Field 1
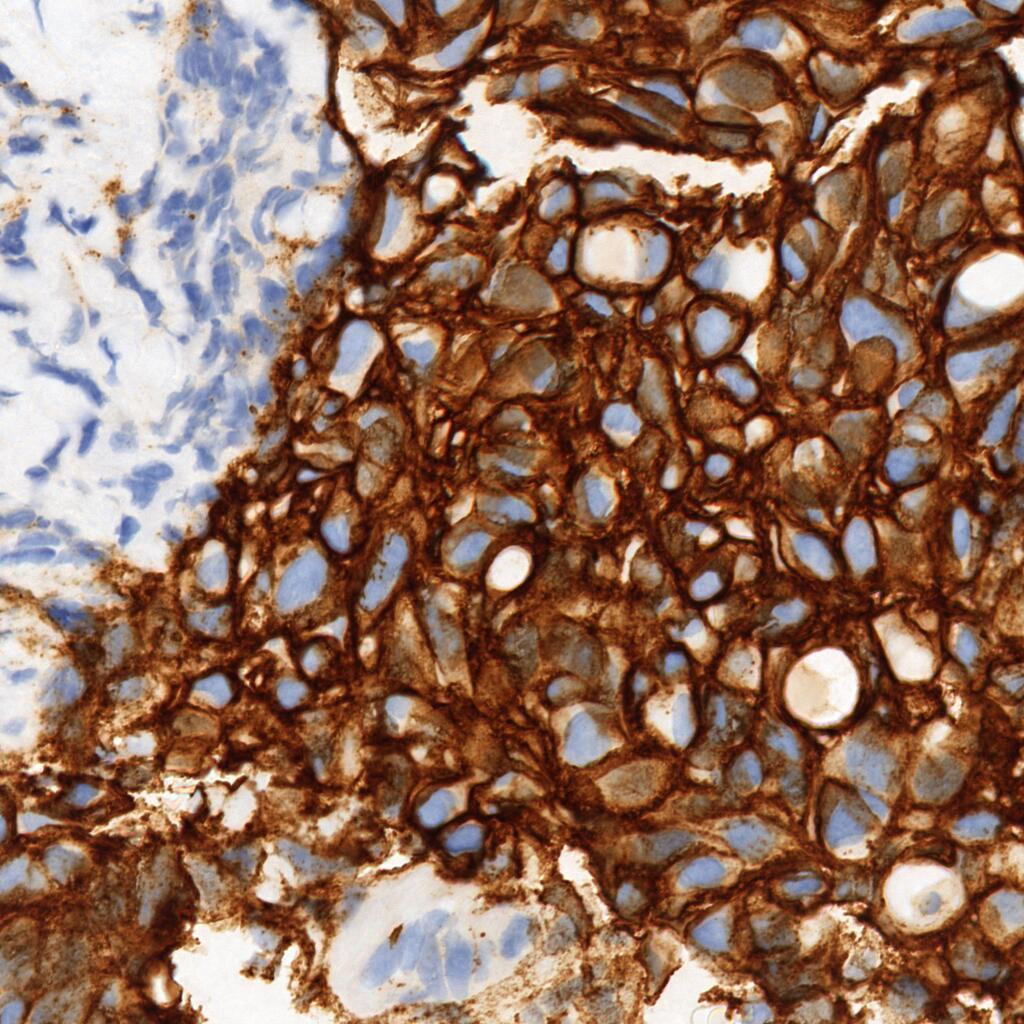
Breast carcinoma, HER2 immunostain.
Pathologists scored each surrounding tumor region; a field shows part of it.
{"region_her2_ihc_score": "3+", "interpretation": "positive"}
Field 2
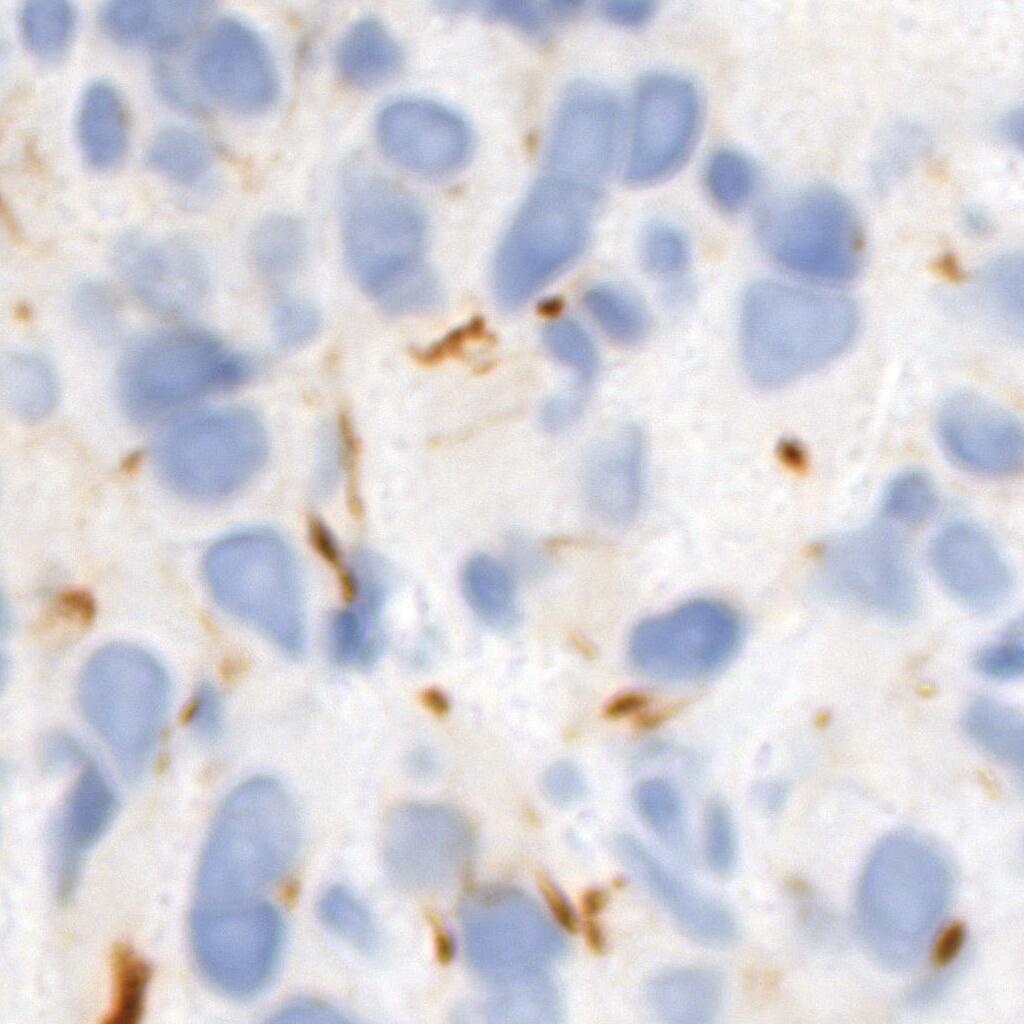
{"region_her2_ihc_score": "1+", "interpretation": "negative"}